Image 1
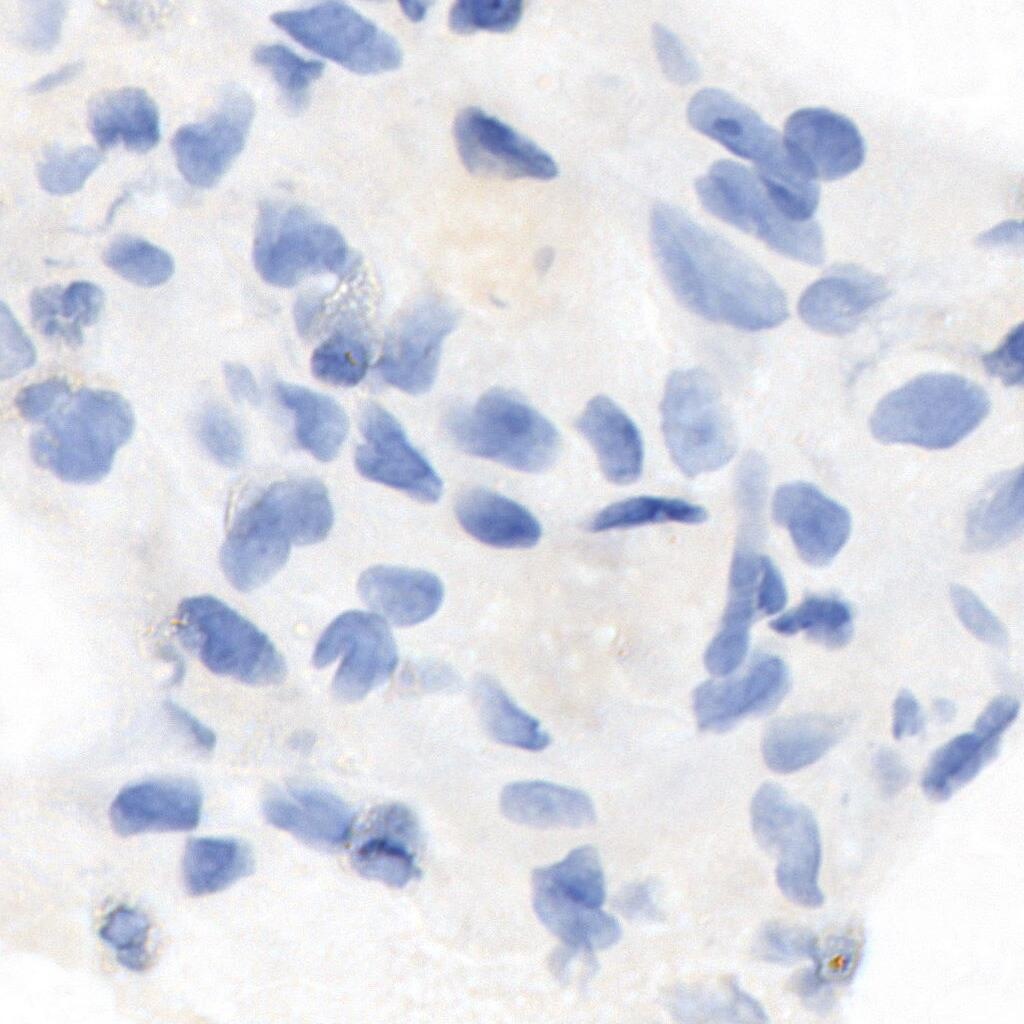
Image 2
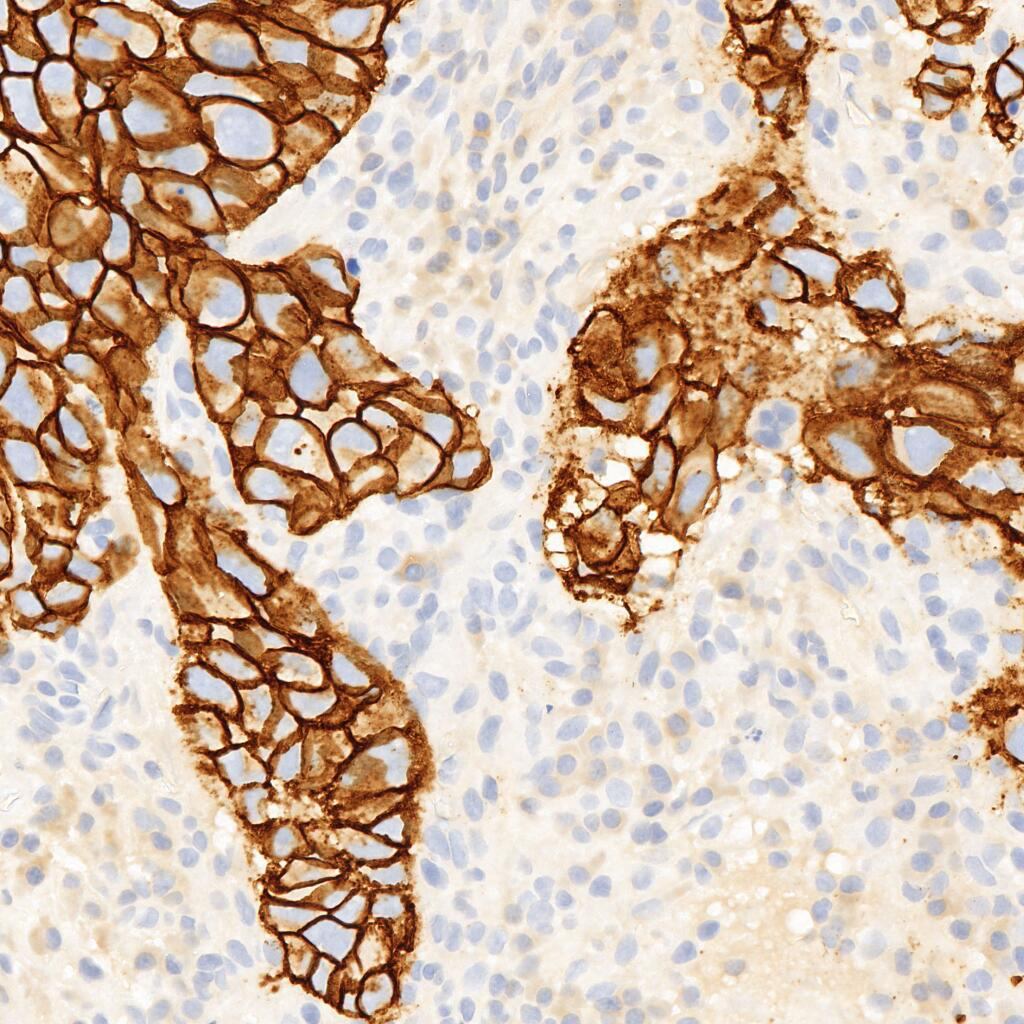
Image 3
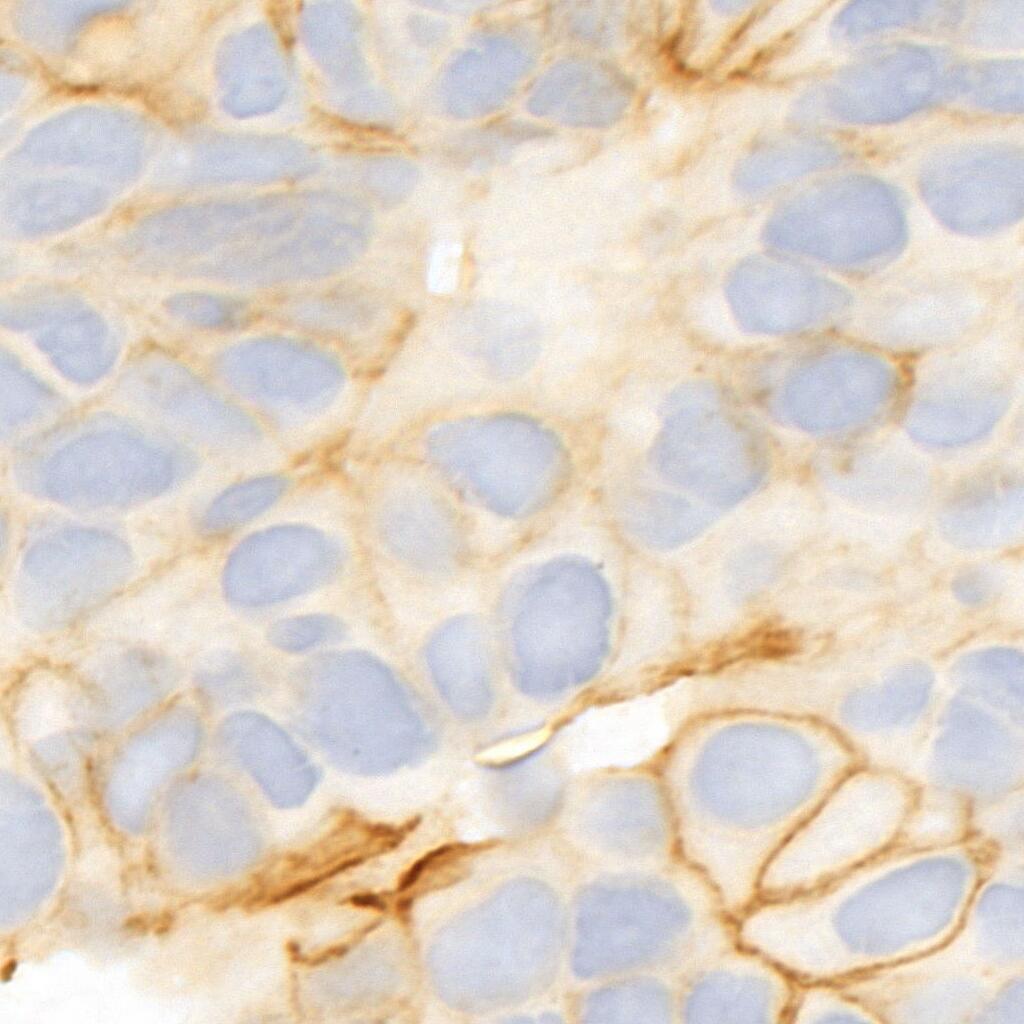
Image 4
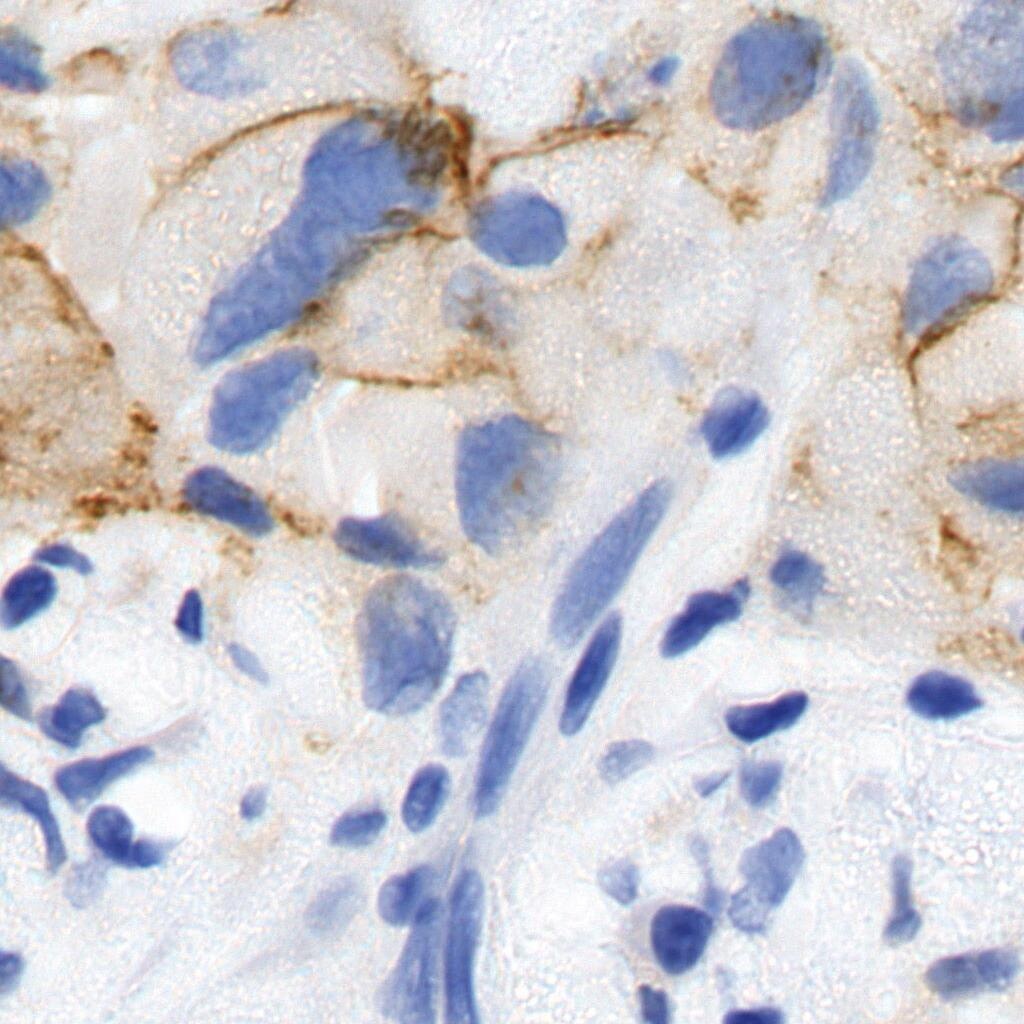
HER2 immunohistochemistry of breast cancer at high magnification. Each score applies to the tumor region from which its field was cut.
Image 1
{"region_her2_score": "0", "interpretation": "negative"}
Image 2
{"region_her2_score": "3+", "interpretation": "positive"}
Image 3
{"region_her2_ihc_score": "1+", "interpretation": "negative"}
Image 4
{"region_her2_ihc_score": "2+", "interpretation": "equivocal"}